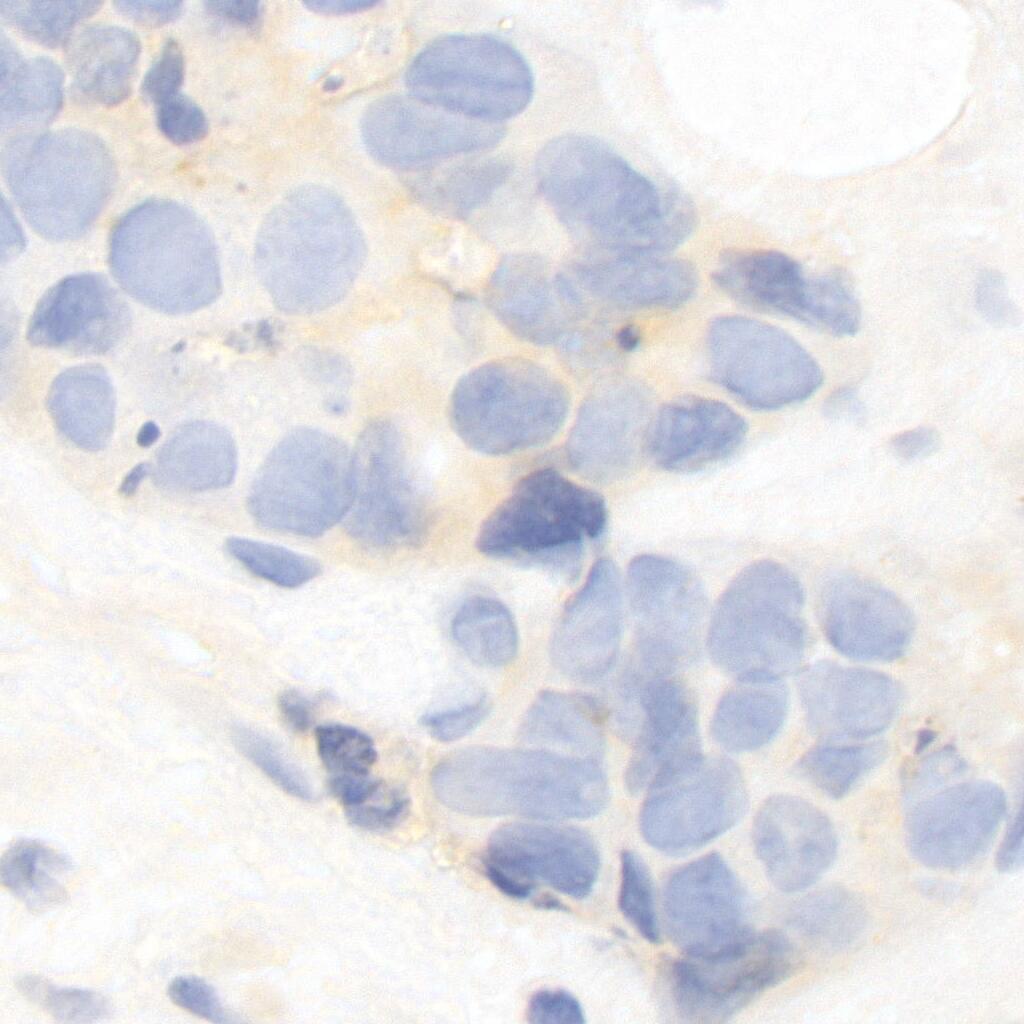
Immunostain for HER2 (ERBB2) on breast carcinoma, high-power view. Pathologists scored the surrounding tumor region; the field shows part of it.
HER2 score of the region: 0, negative.